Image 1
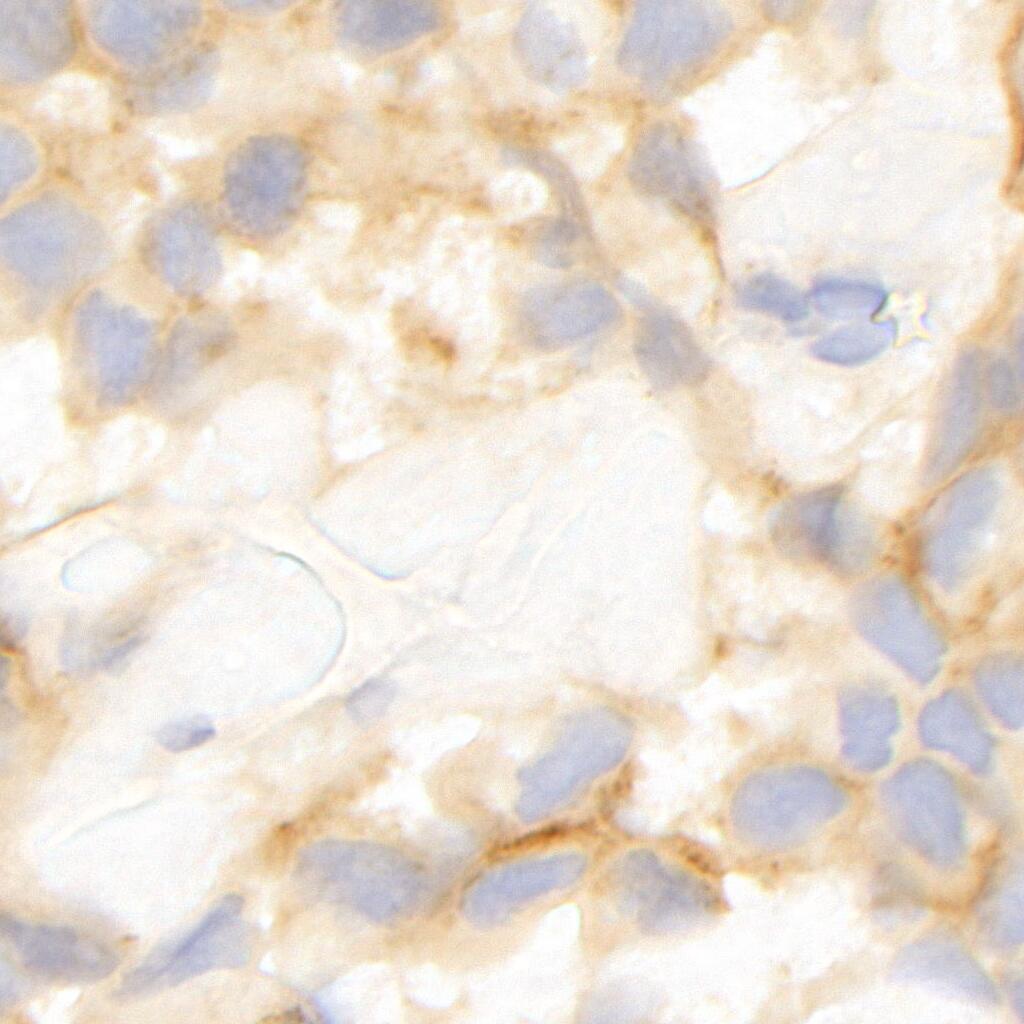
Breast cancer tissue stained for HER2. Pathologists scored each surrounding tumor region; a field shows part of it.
Region's HER2 IHC score: 1+ (negative).
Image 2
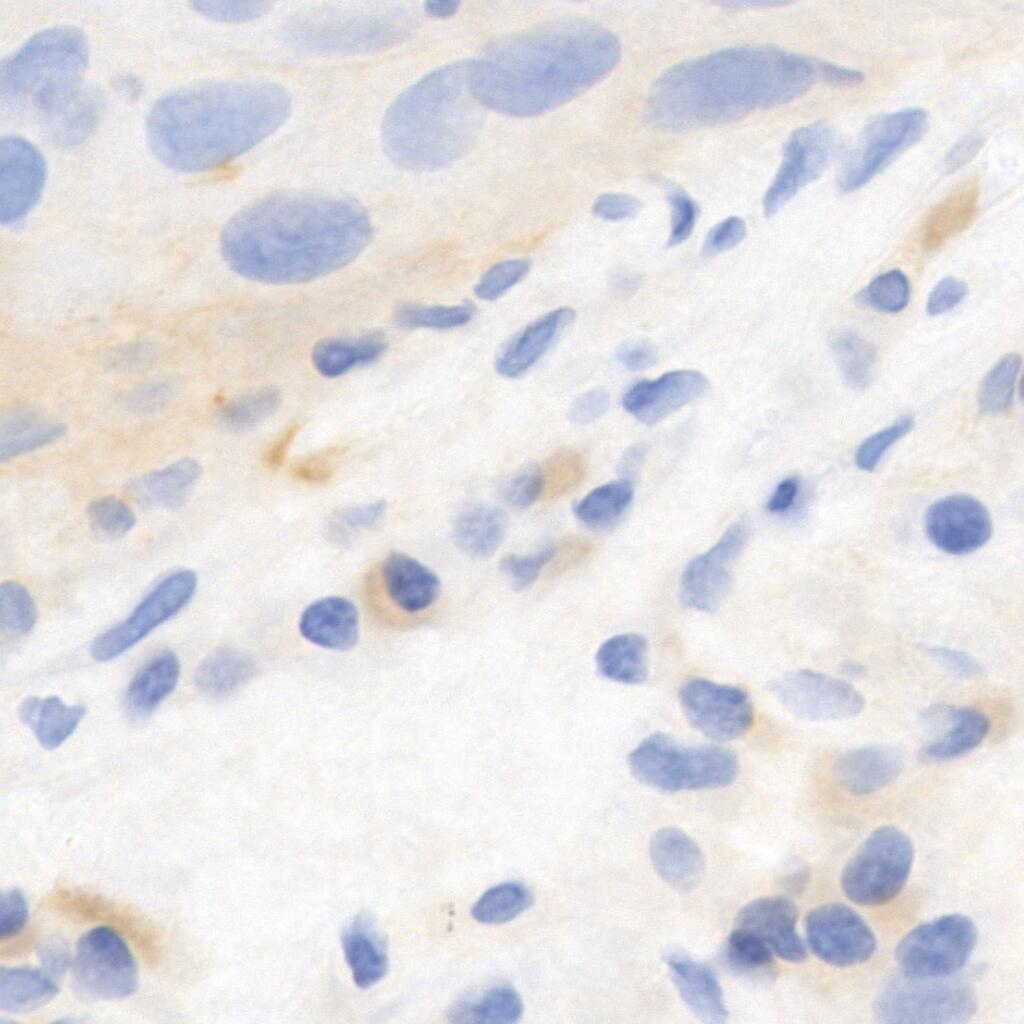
HER2 score of the region: 0, negative.
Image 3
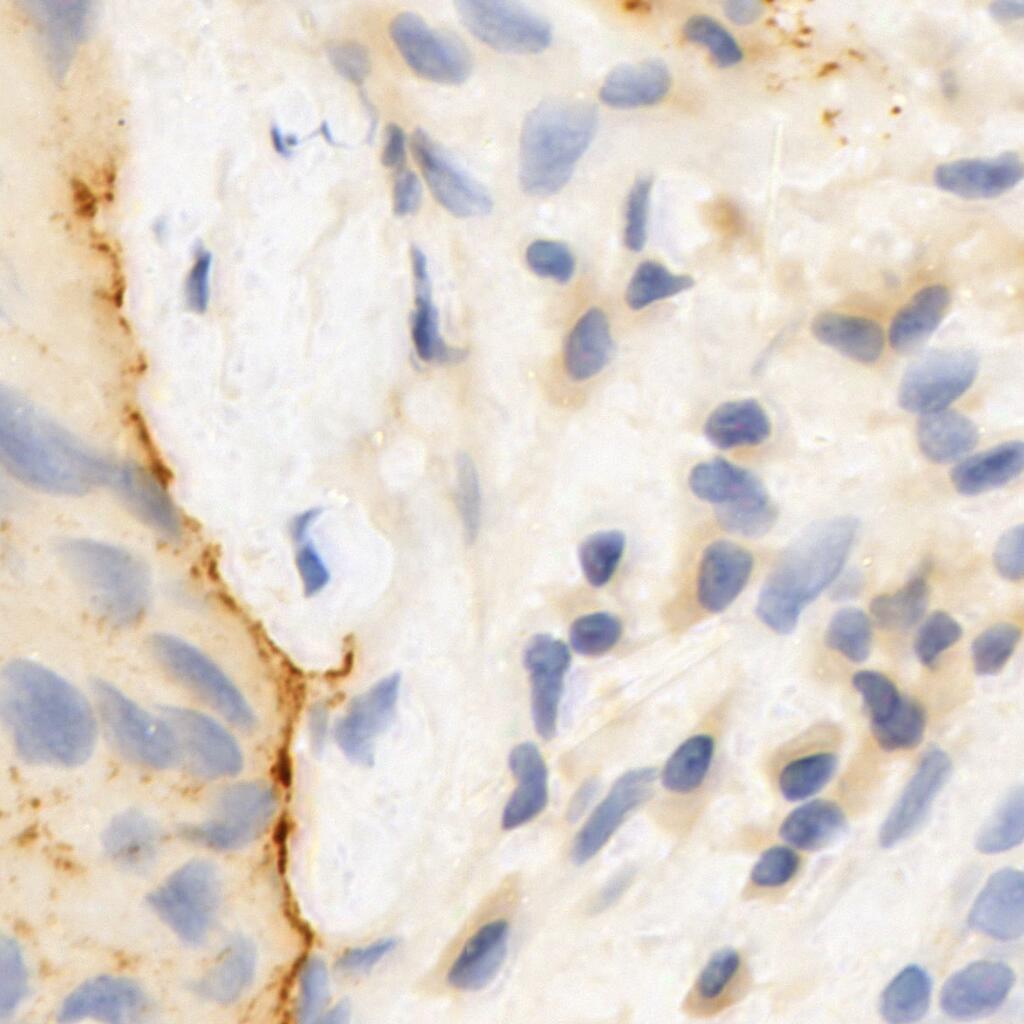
The region is negative for HER2 by immunohistochemistry (score 1+).